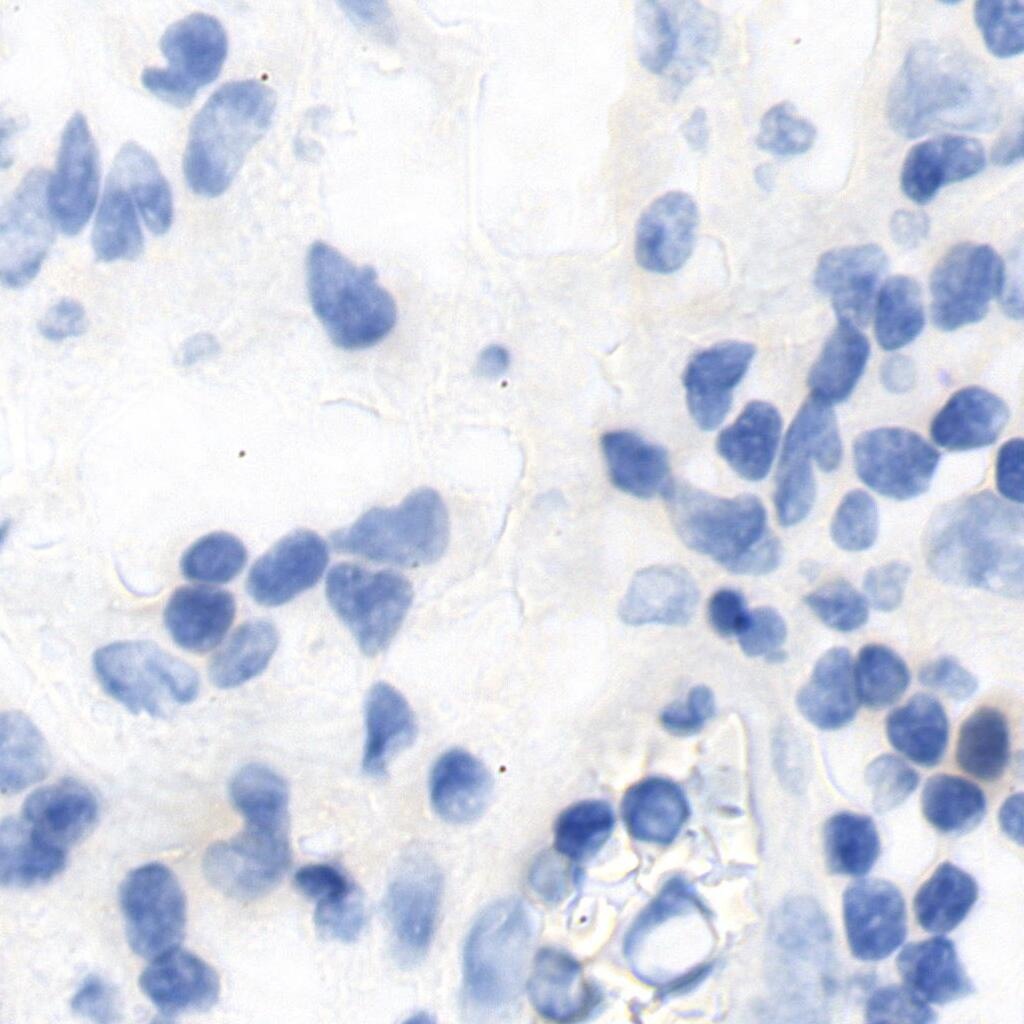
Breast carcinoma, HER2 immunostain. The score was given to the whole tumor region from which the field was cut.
{"region_her2_score": "0", "interpretation": "negative"}